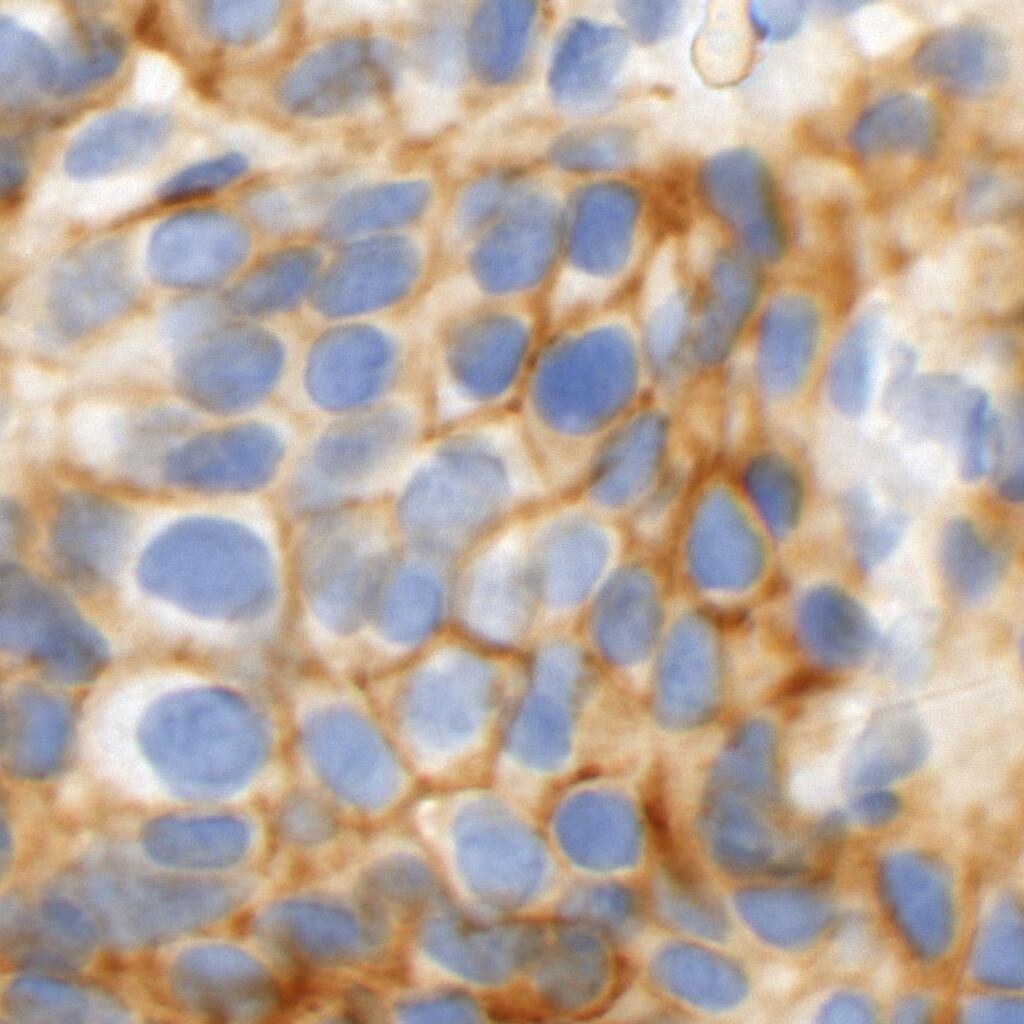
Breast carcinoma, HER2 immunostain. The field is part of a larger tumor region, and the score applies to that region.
HER2 score of the region: 2+ (equivocal).